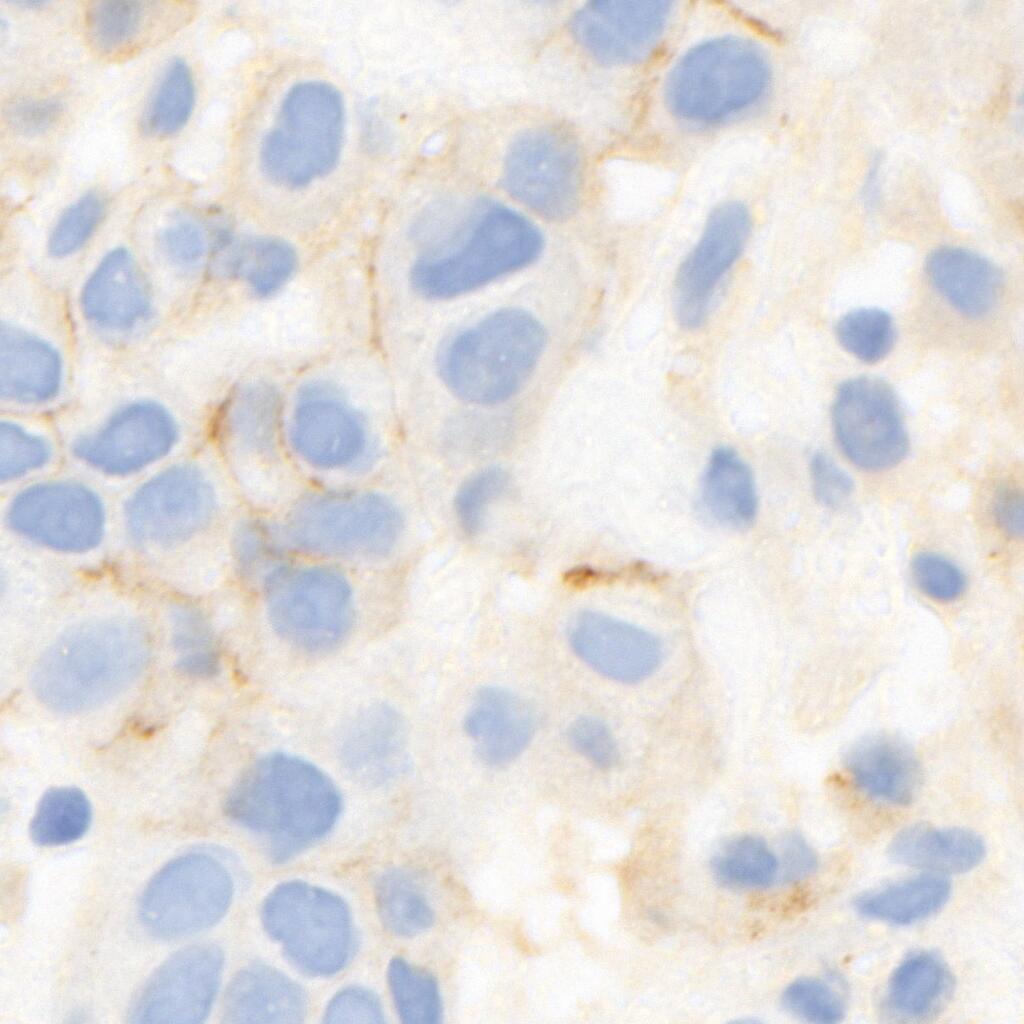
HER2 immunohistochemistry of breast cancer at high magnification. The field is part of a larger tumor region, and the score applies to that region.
{"region_her2_score": "1+", "interpretation": "negative"}